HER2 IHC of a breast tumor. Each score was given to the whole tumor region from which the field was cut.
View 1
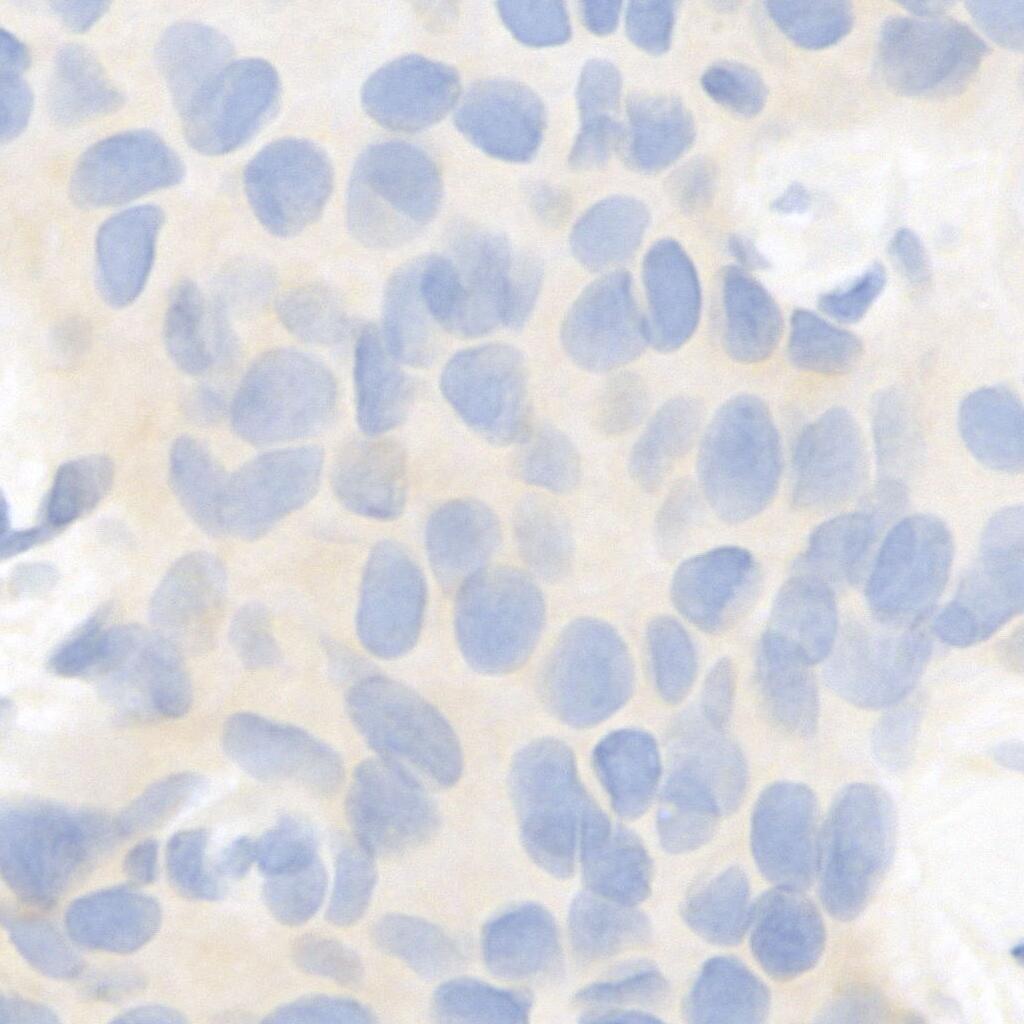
The region is negative for HER2 by immunohistochemistry (score 0).
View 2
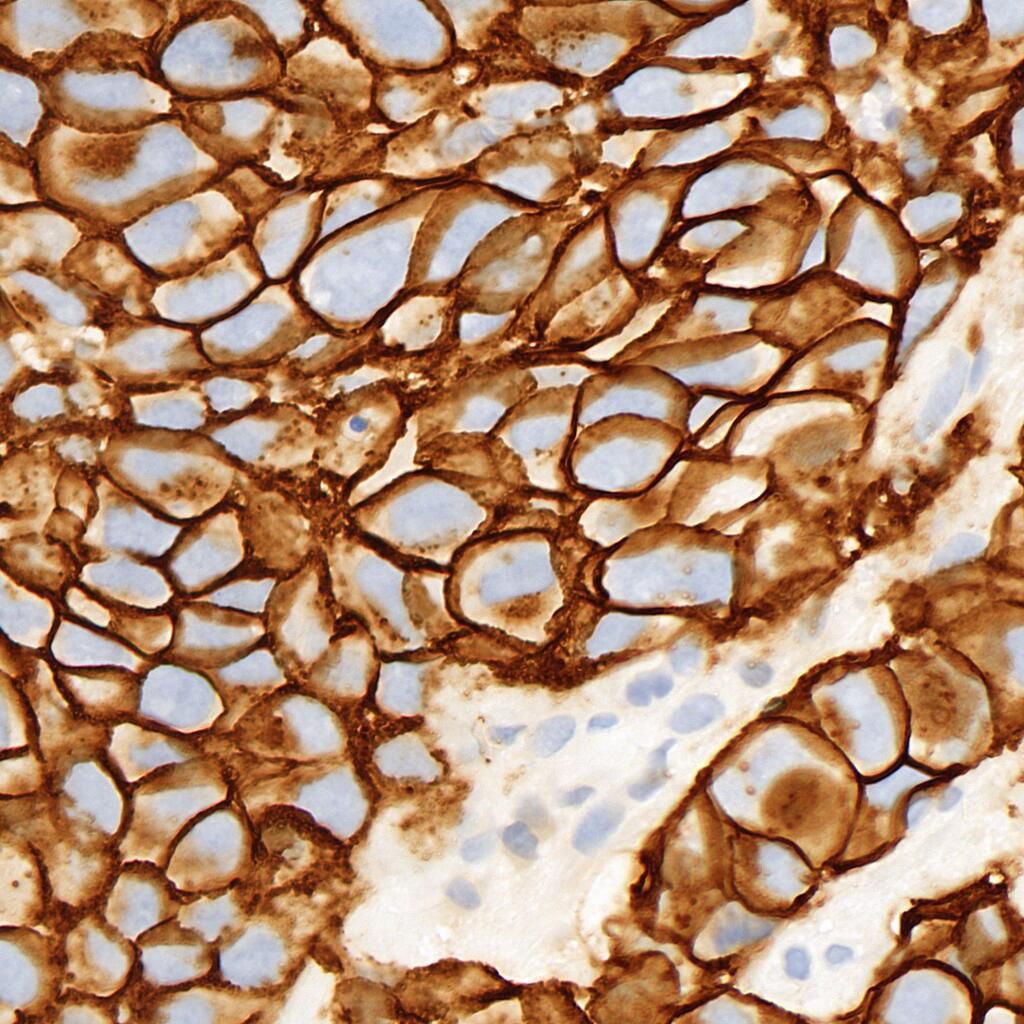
The region is positive for HER2 by immunohistochemistry (score 3+).